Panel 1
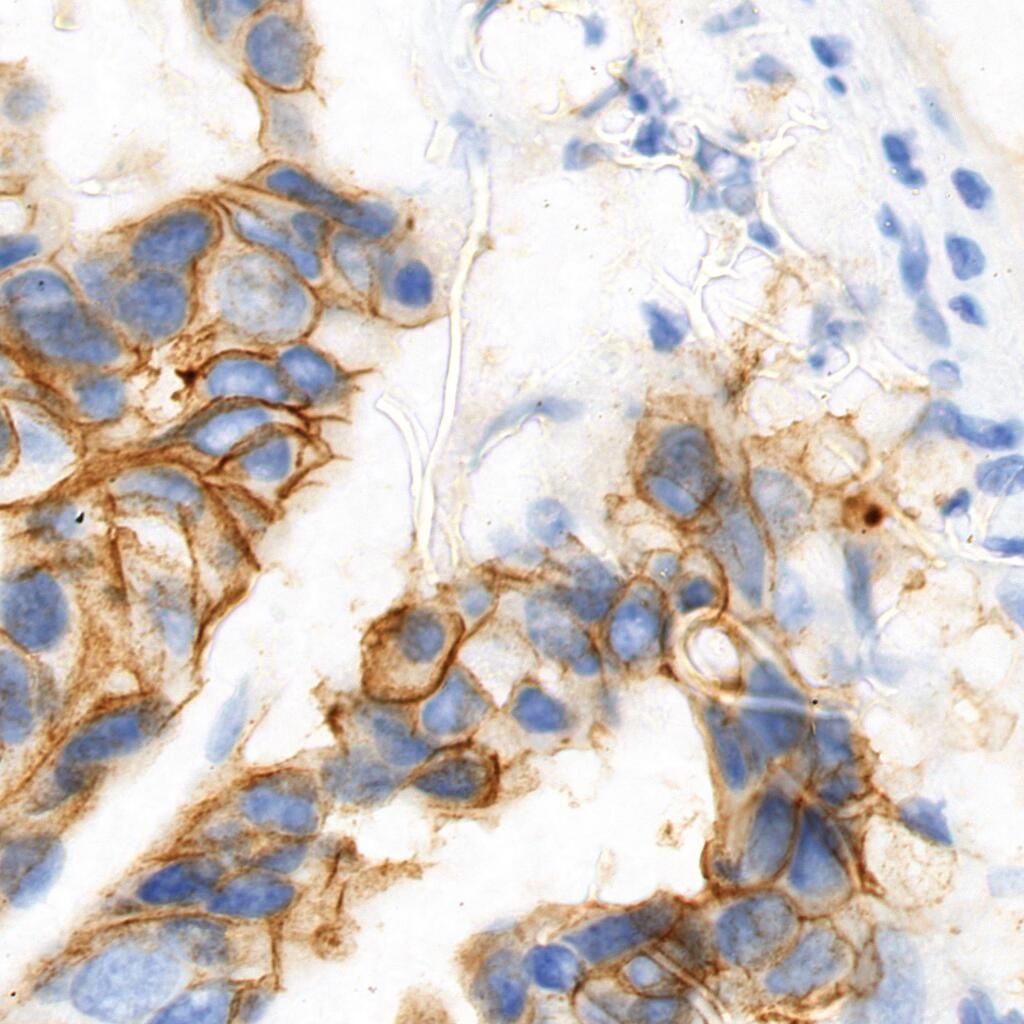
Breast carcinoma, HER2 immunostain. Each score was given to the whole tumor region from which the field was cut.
IHC score of the tumor region: 2+, equivocal.
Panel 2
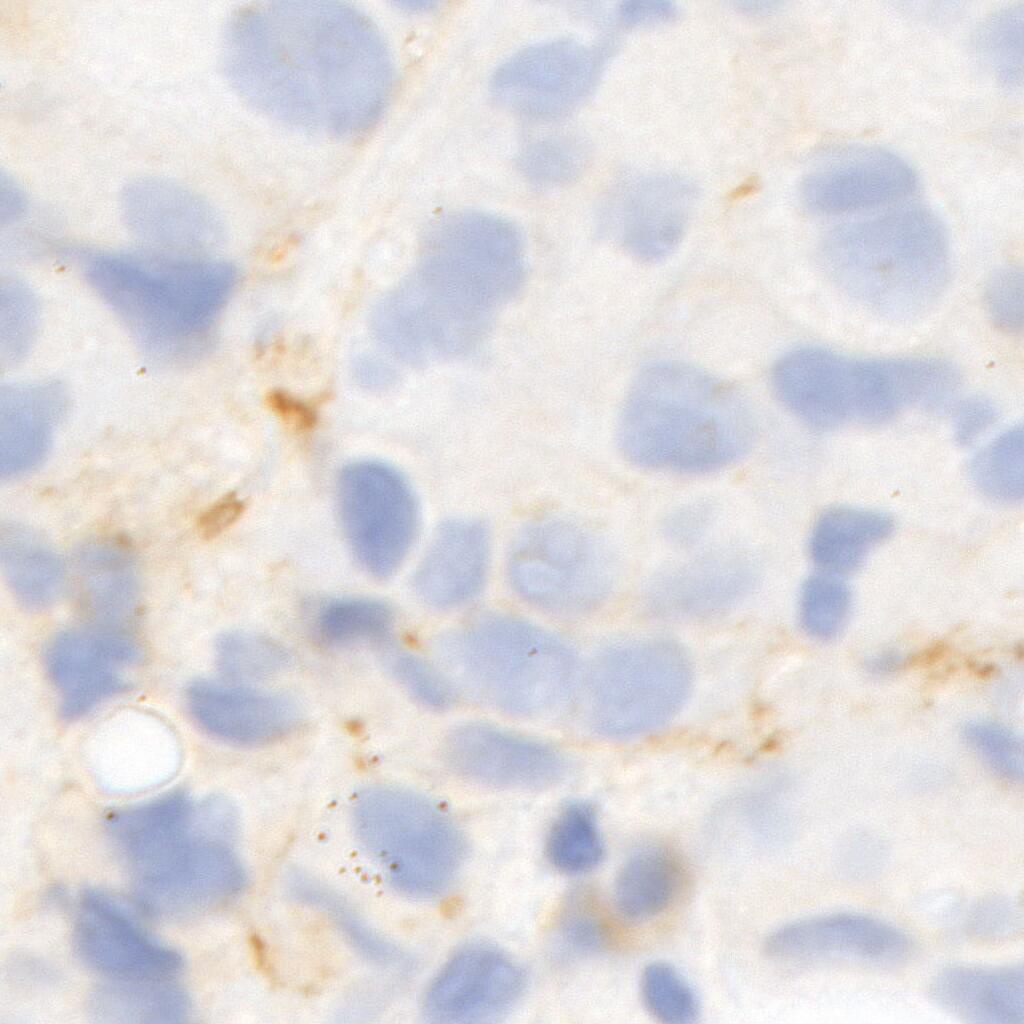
The region is negative for HER2 by immunohistochemistry (score 1+).